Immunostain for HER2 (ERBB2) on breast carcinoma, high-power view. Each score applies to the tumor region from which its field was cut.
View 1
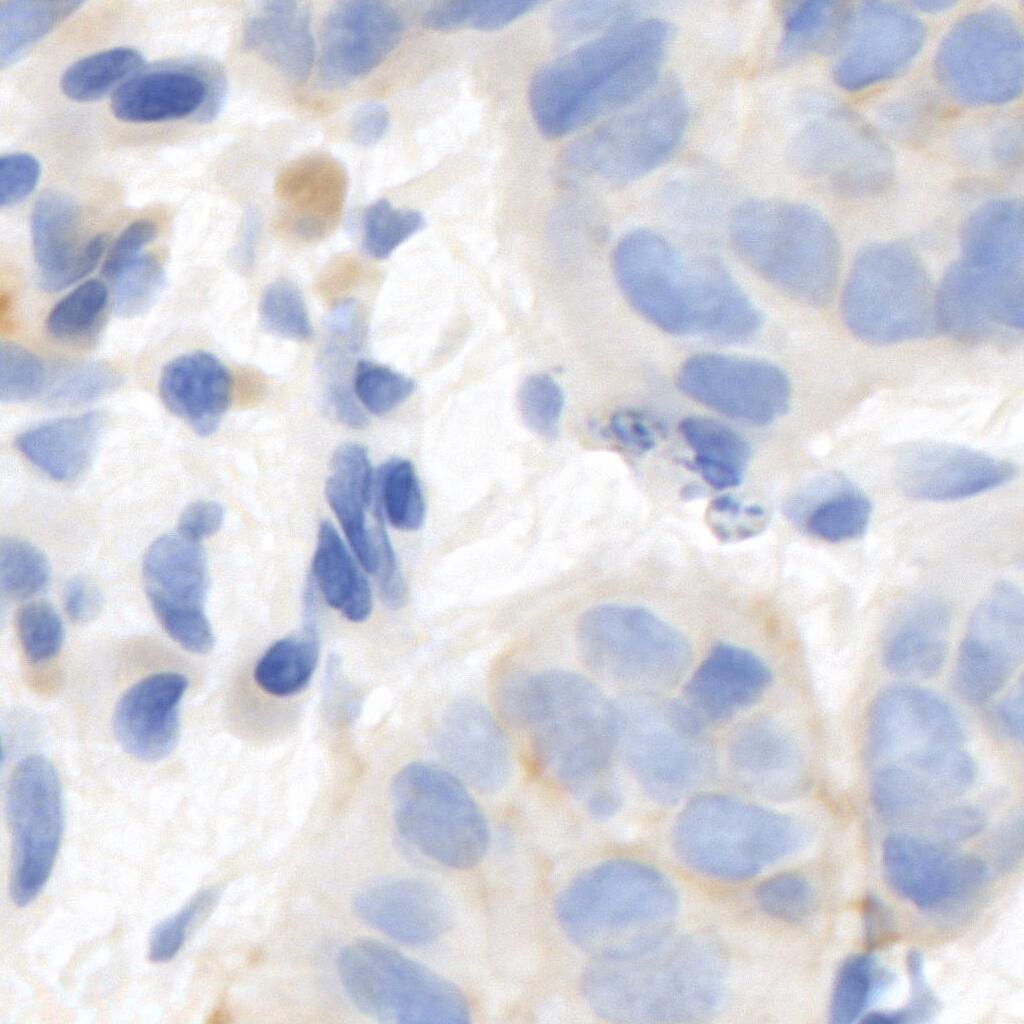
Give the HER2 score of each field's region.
IHC score of the tumor region: 1+, negative.
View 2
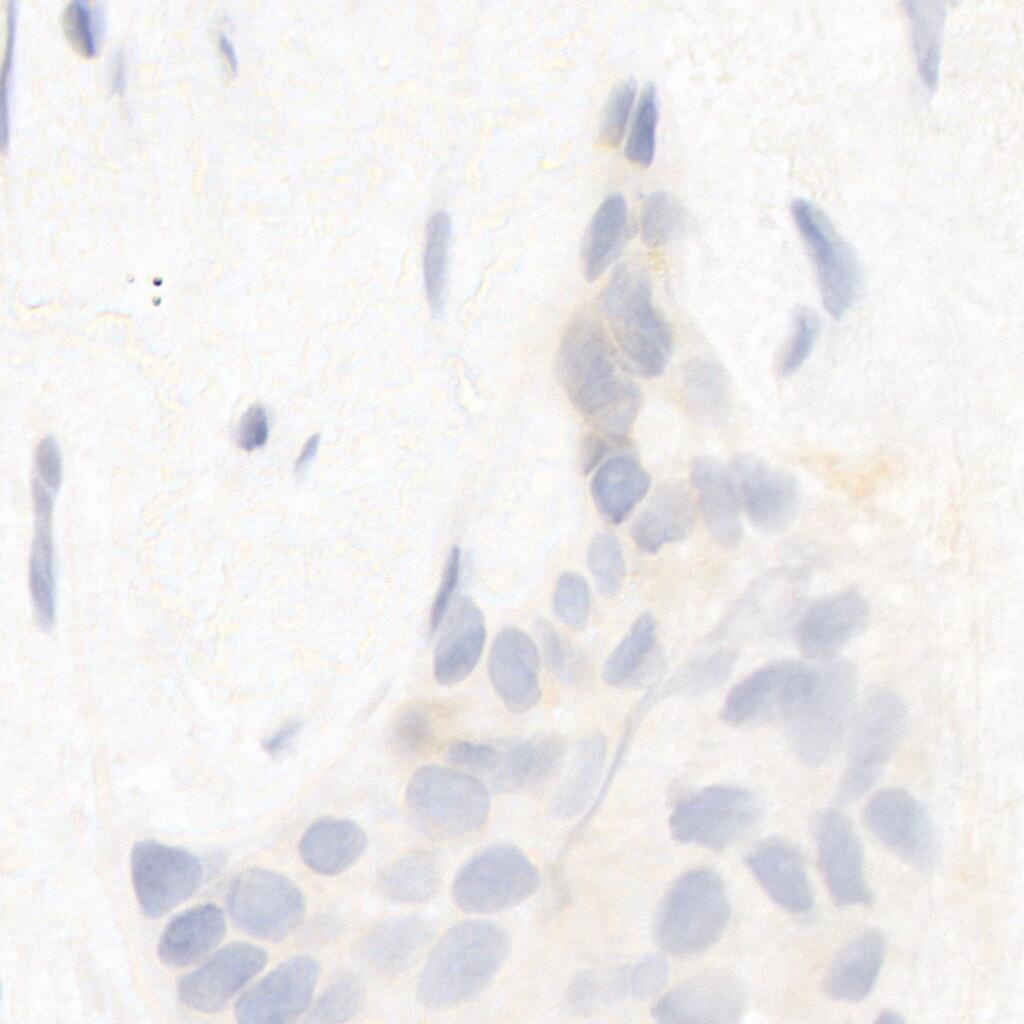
The region scores 0, which is negative.
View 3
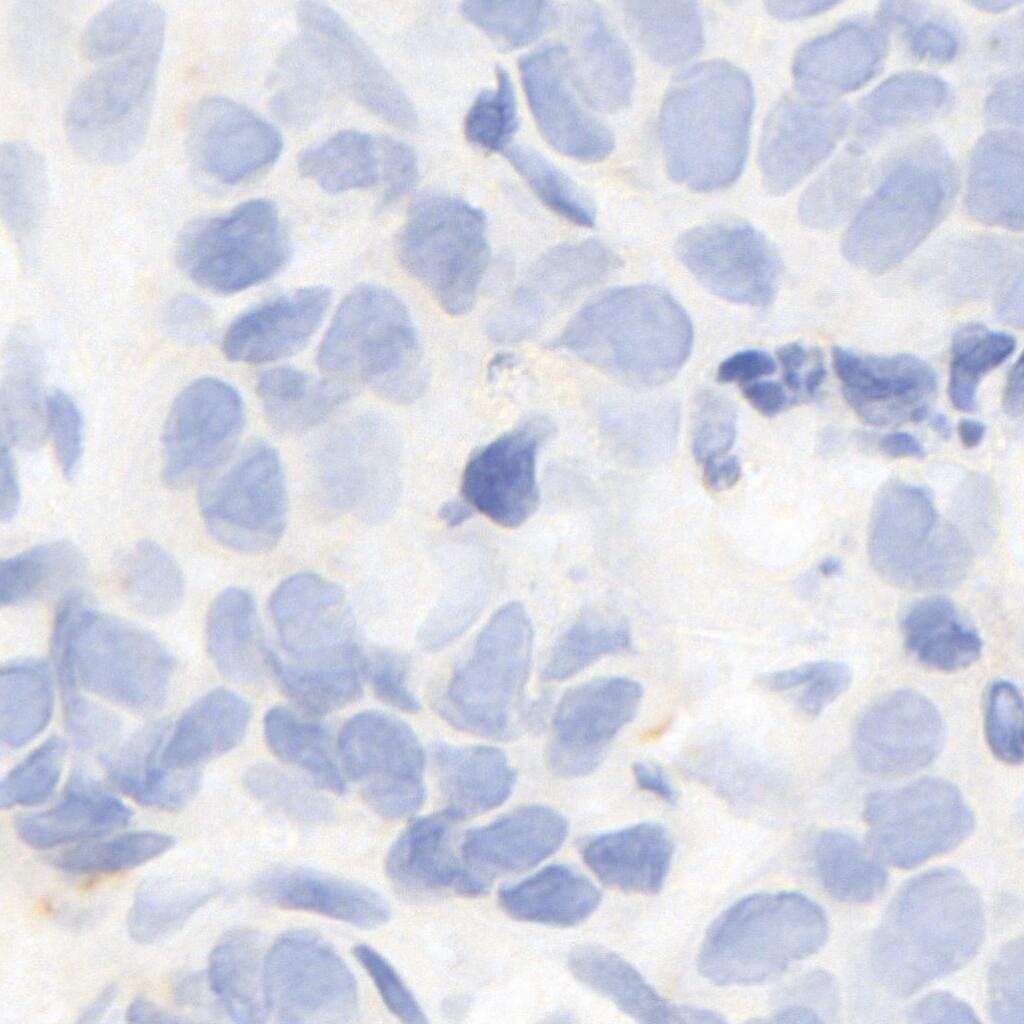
The region scores 0, which is negative.